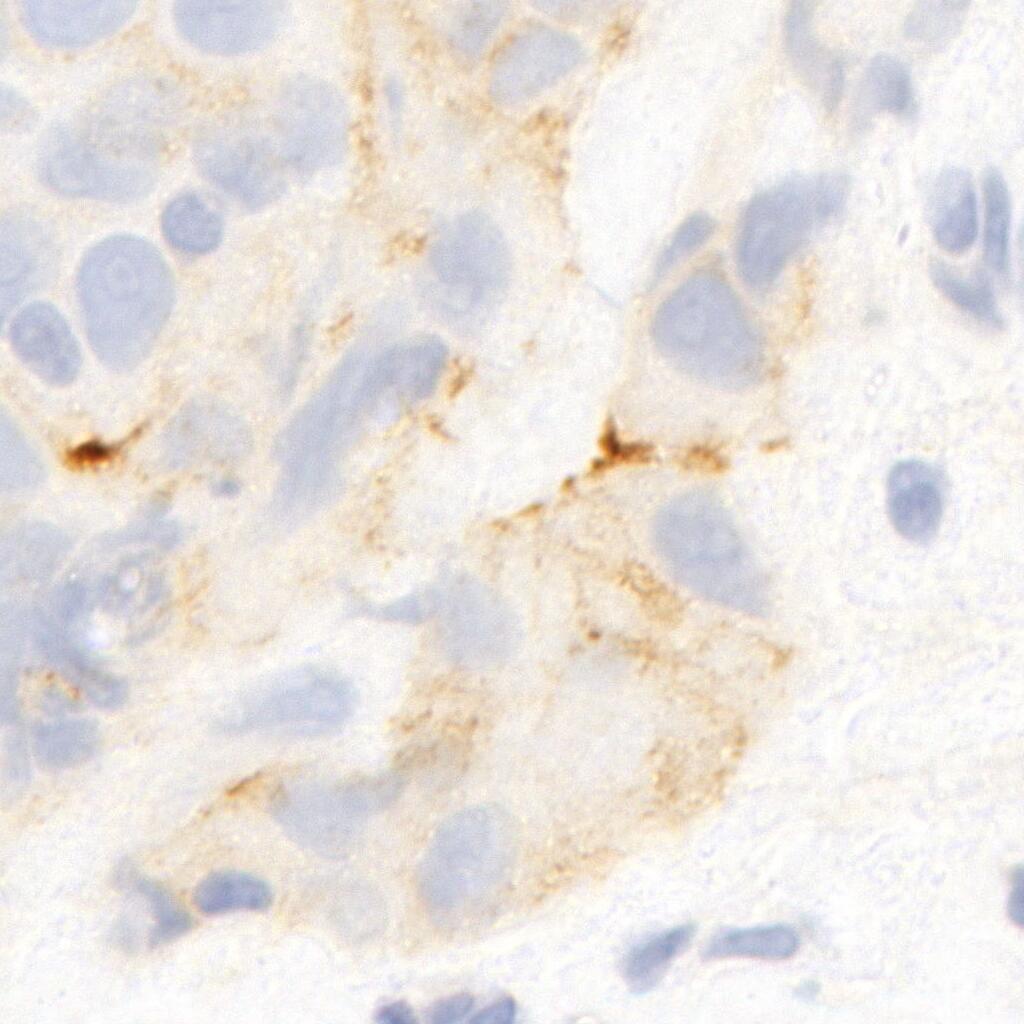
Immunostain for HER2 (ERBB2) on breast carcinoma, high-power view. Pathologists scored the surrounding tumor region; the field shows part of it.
The region scores 1+, which is negative. One field does not decide a patient's score, which is read over all tumor cells in the specimen.